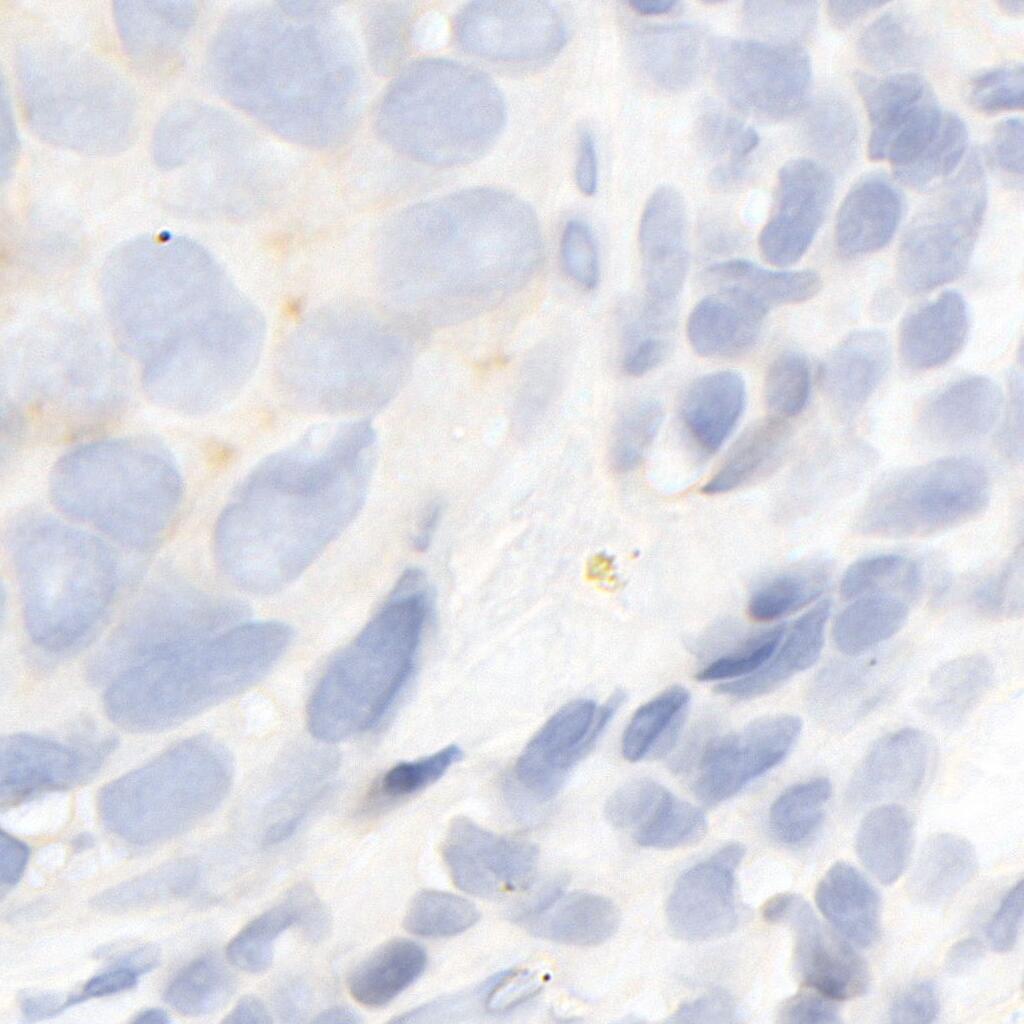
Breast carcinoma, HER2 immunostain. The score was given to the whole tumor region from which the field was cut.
{"region_her2_score": "0", "interpretation": "negative"}